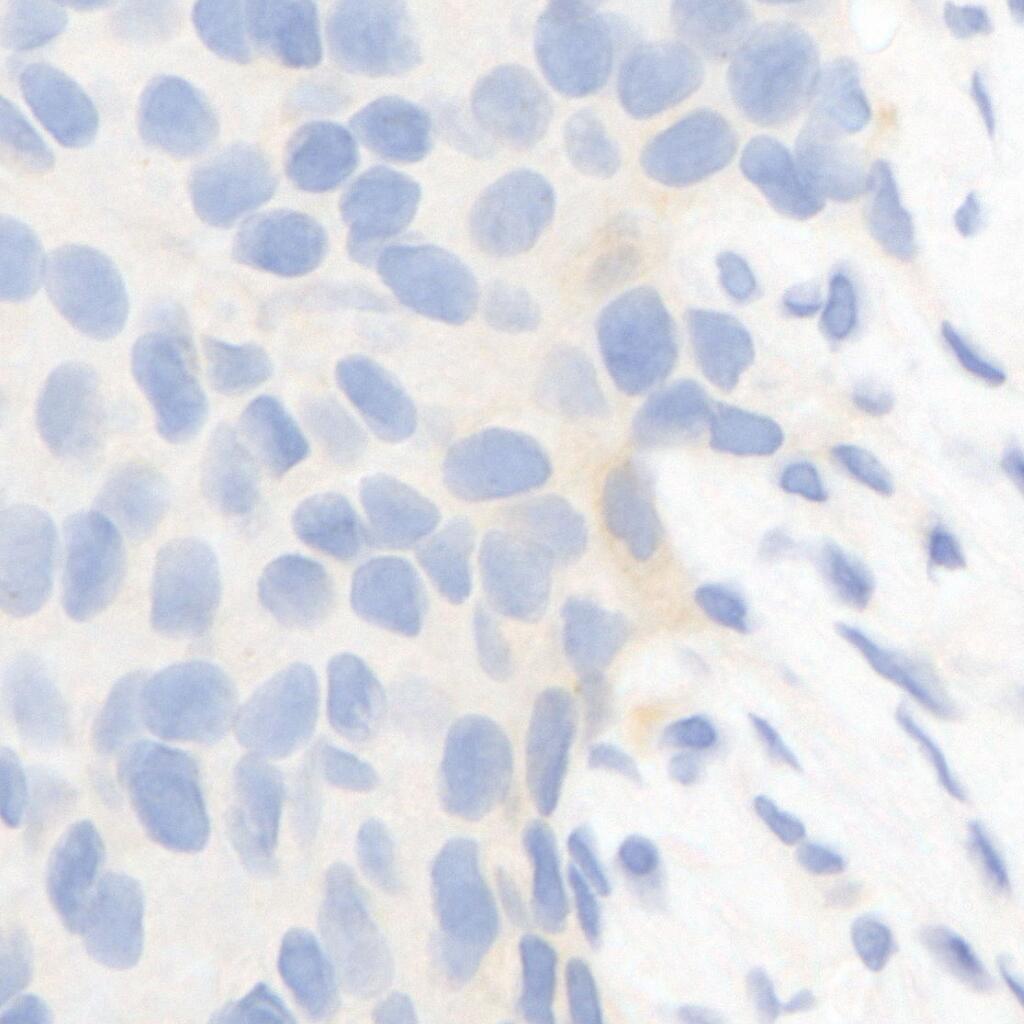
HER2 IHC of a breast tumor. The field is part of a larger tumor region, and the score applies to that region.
{"region_her2_ihc_score": "0", "interpretation": "negative"}